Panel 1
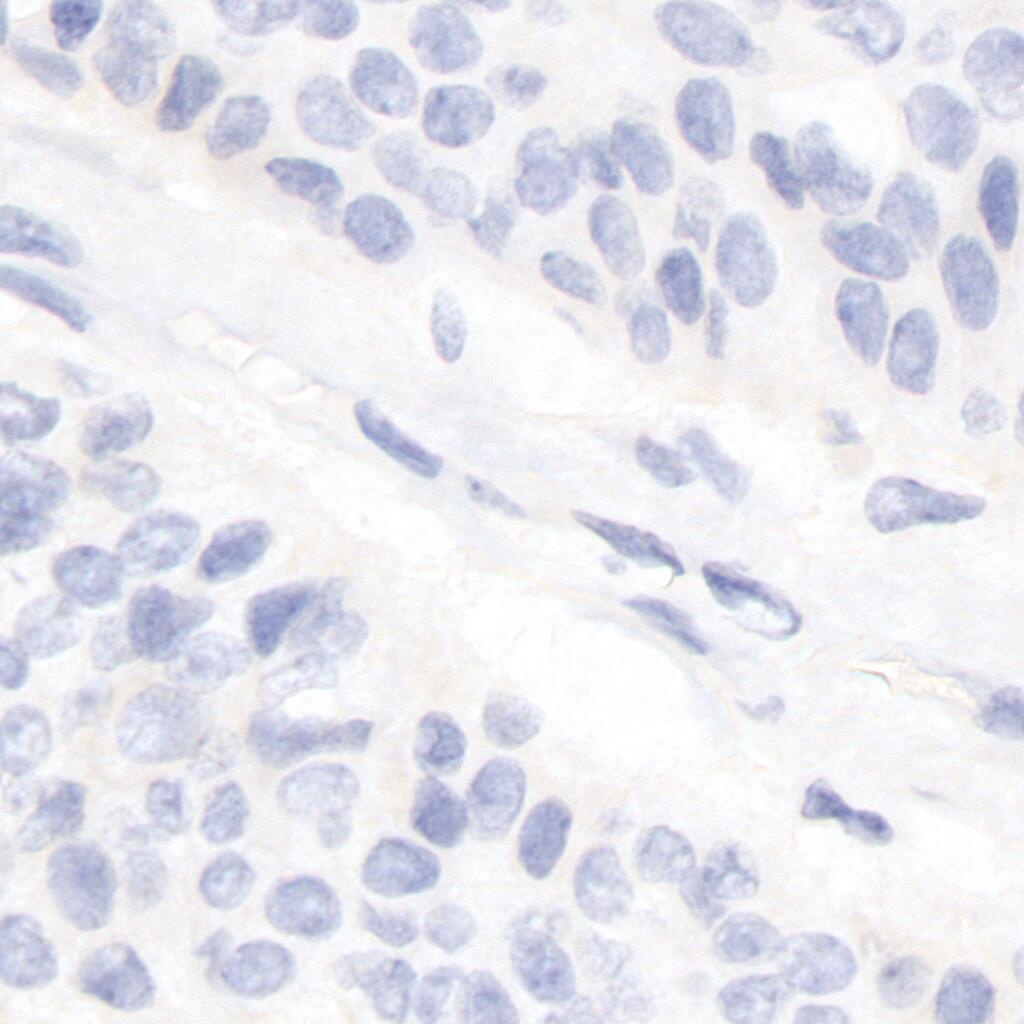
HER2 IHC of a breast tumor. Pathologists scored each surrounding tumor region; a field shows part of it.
Region's HER2 IHC score: 0
Interpretation: negative
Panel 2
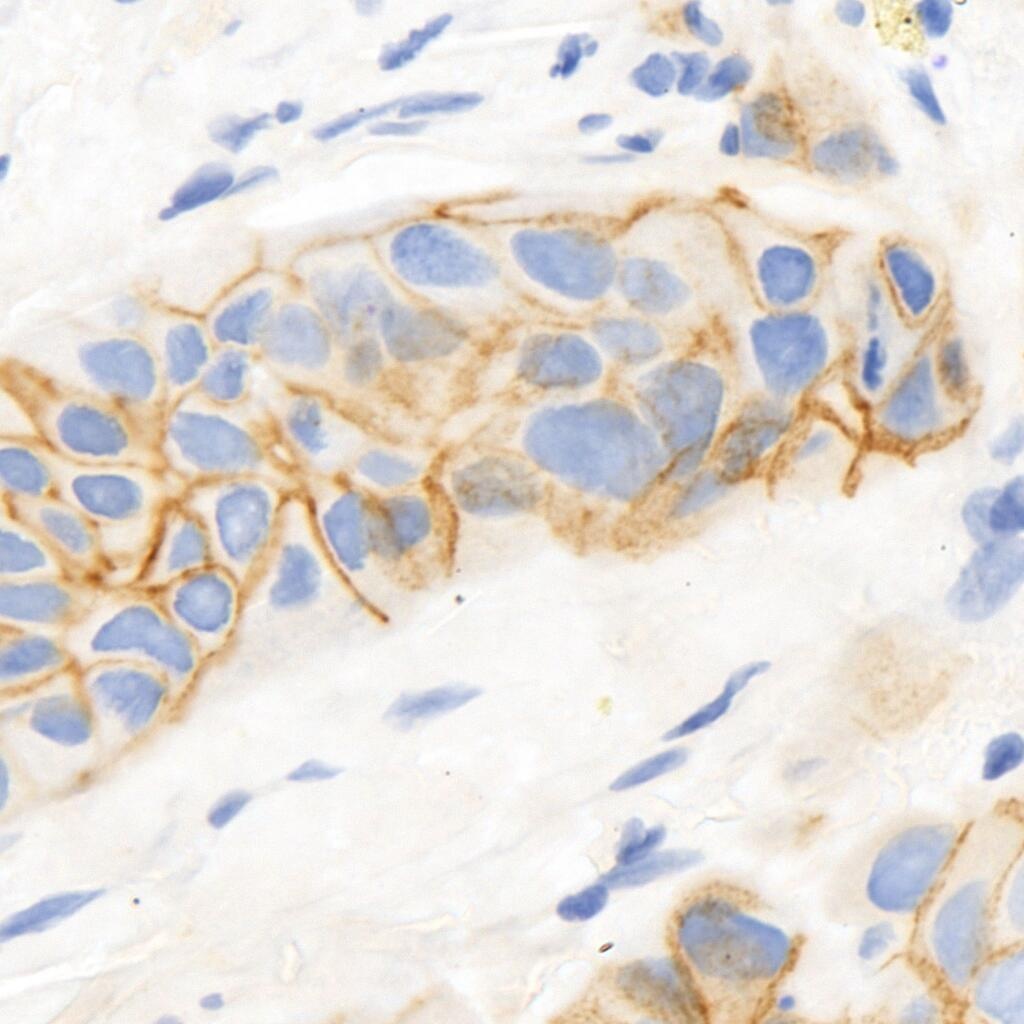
Region's HER2 IHC score: 2+
Interpretation: equivocal
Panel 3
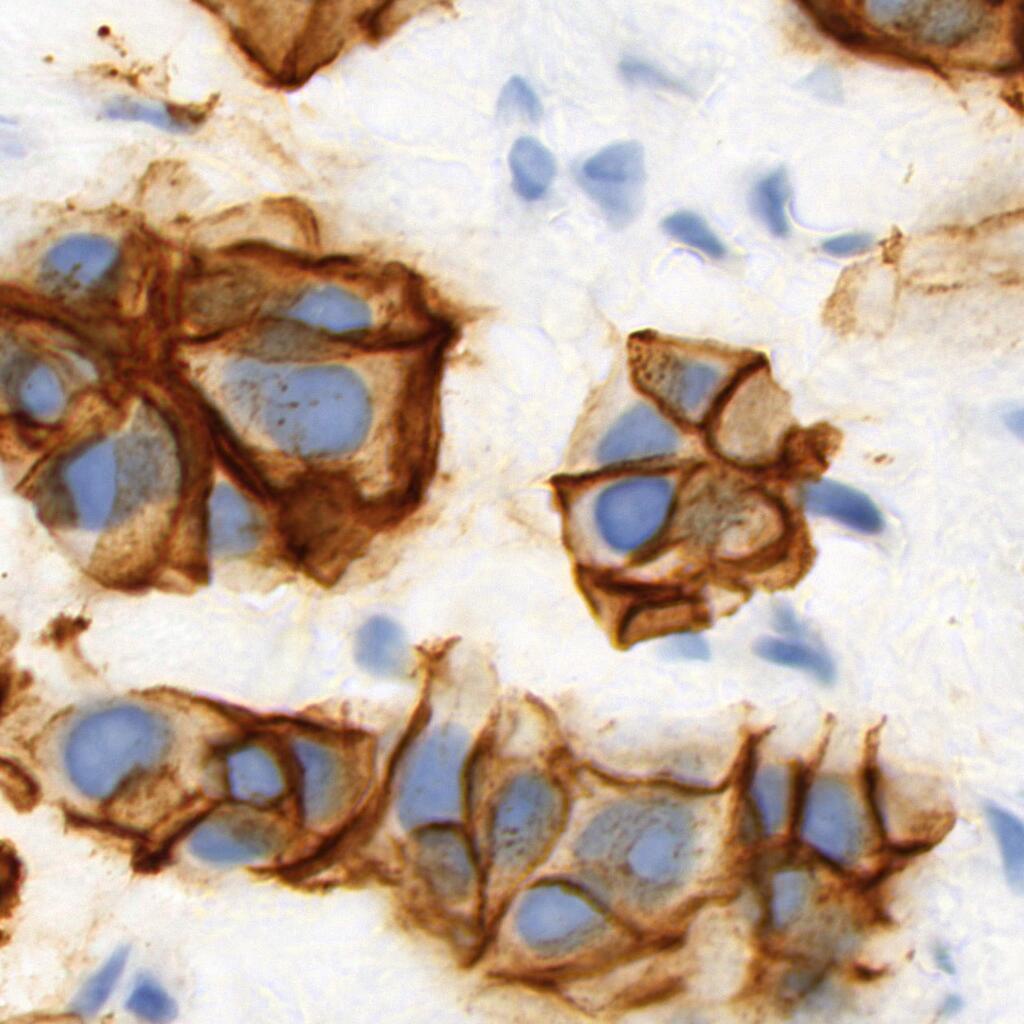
Region's HER2 IHC score: 3+
Interpretation: positive
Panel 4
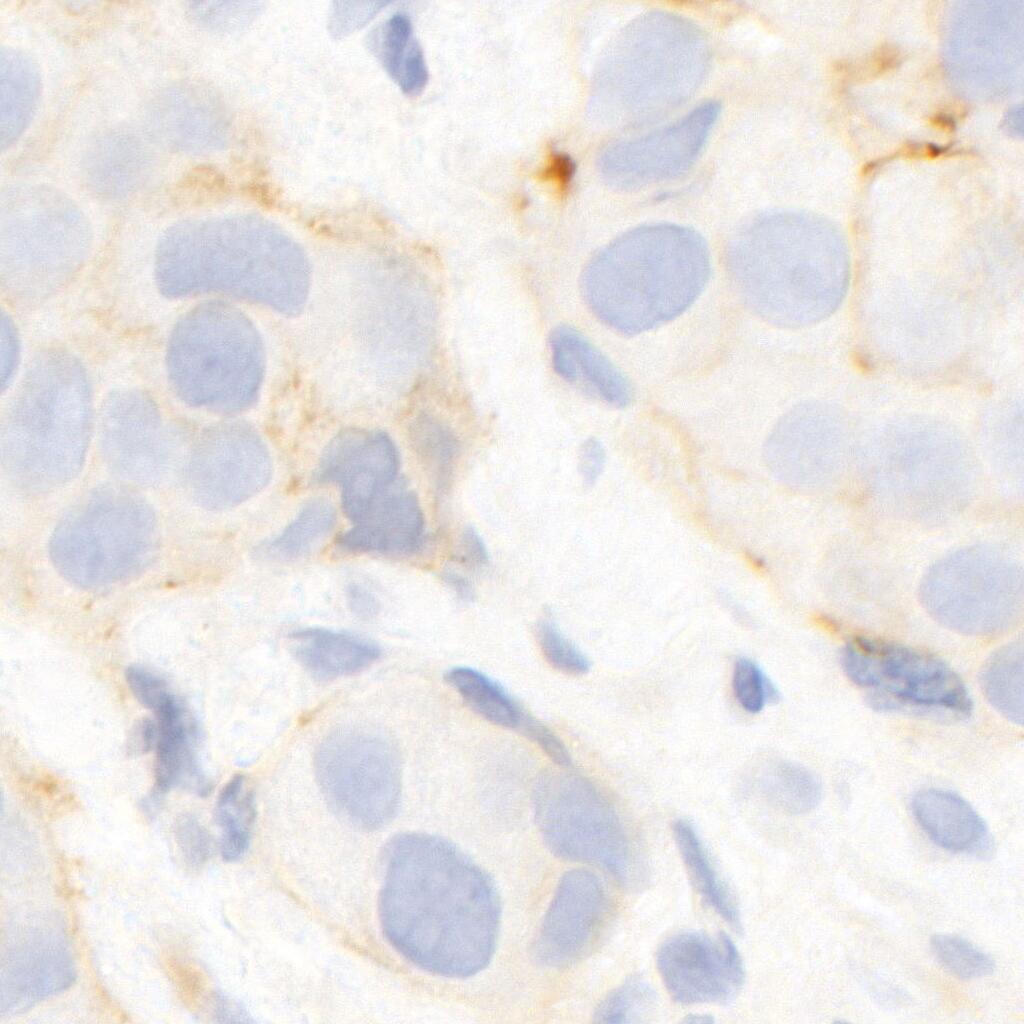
HER2 score of the region: 1+
Interpretation: negative